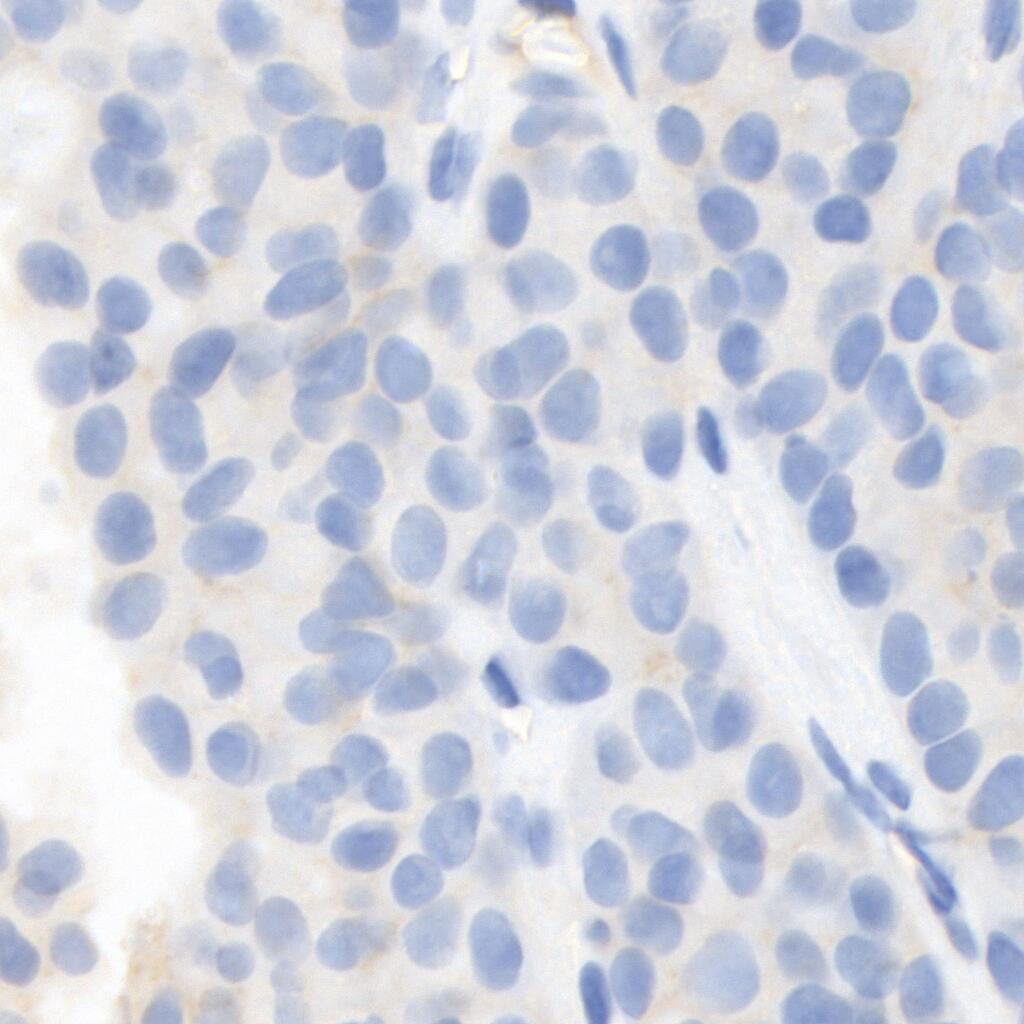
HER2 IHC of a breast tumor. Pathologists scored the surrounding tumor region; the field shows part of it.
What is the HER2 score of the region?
The region scores 0, which is negative. A patient's HER2 score is read over the whole tumor, not one field.